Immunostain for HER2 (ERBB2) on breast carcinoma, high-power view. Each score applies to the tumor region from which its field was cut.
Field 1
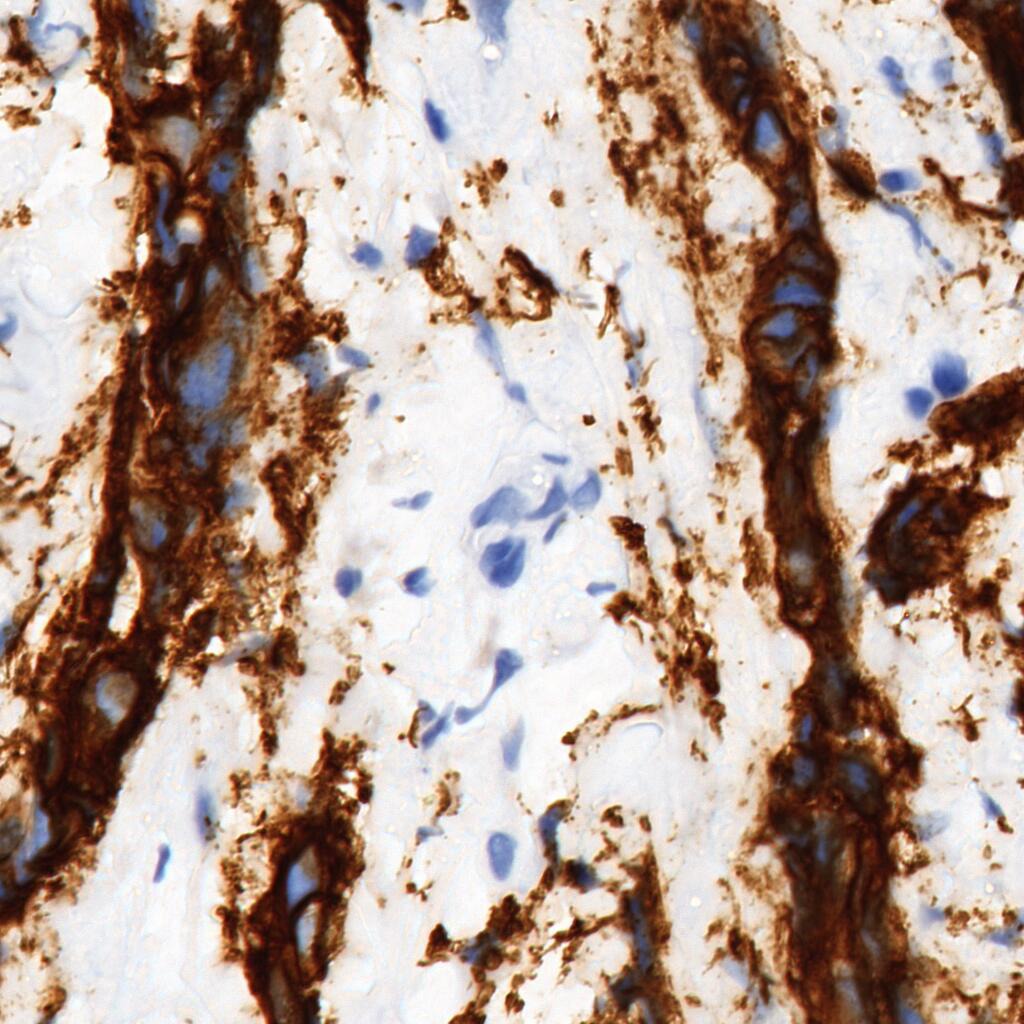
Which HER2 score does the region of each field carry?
IHC score of the tumor region: 3+ (positive). A patient's HER2 score is read over the whole tumor, not one field.
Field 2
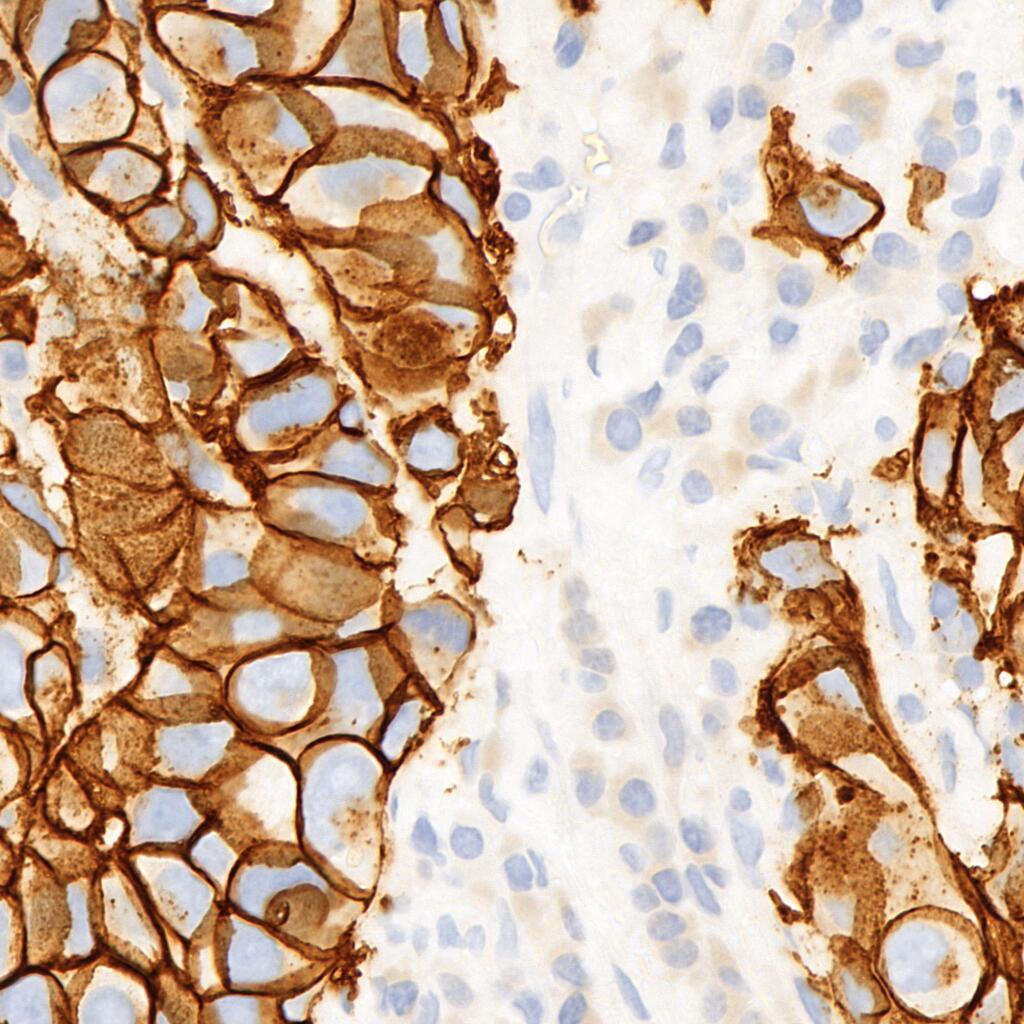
The region scores 3+, a score defined as strong, complete circumferential membrane staining in more than 10% of tumor cells. The result is positive.